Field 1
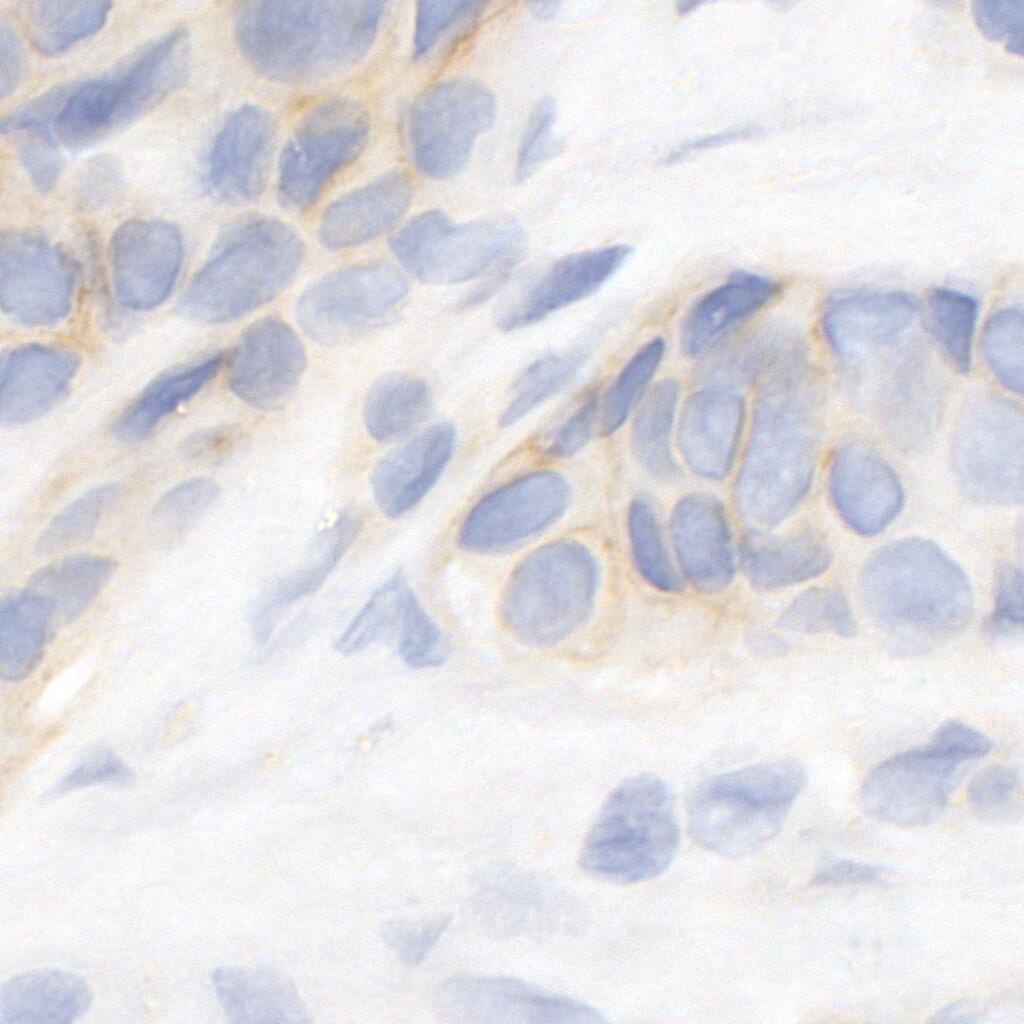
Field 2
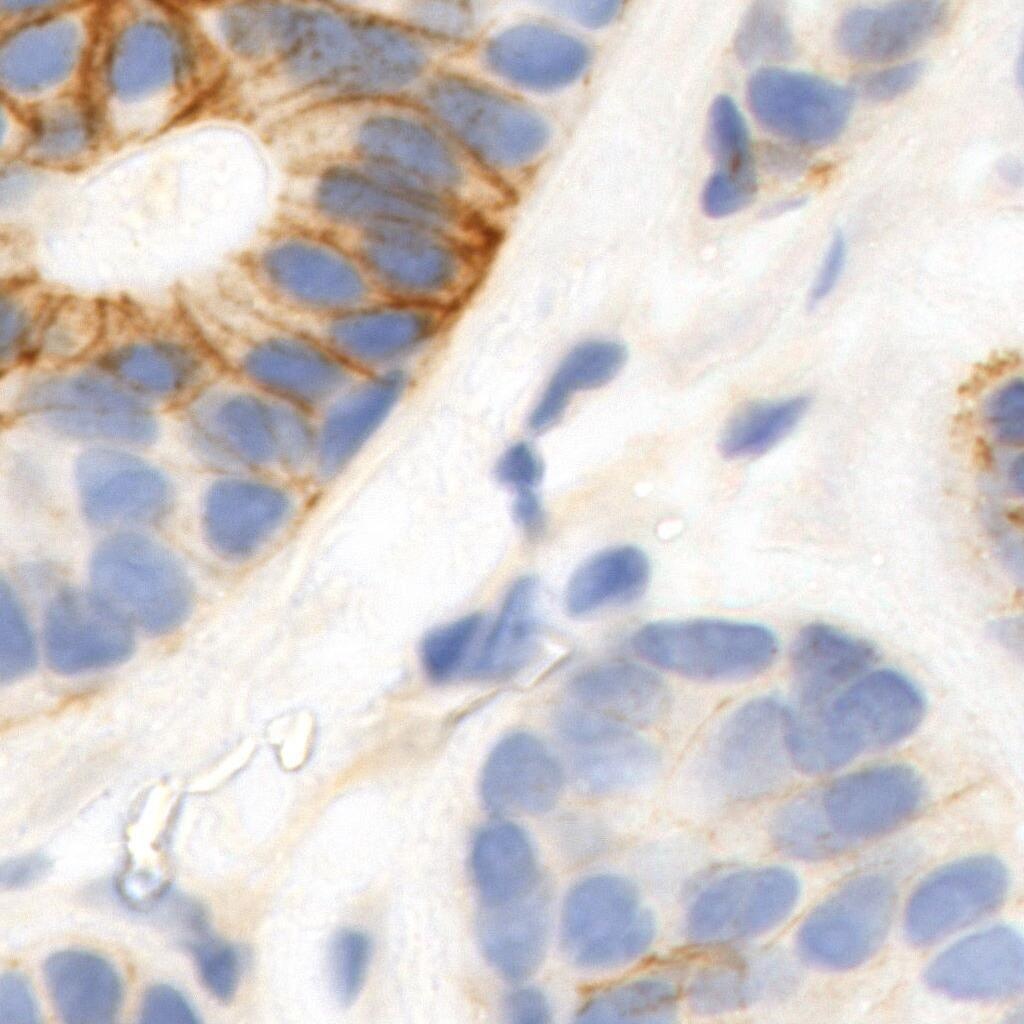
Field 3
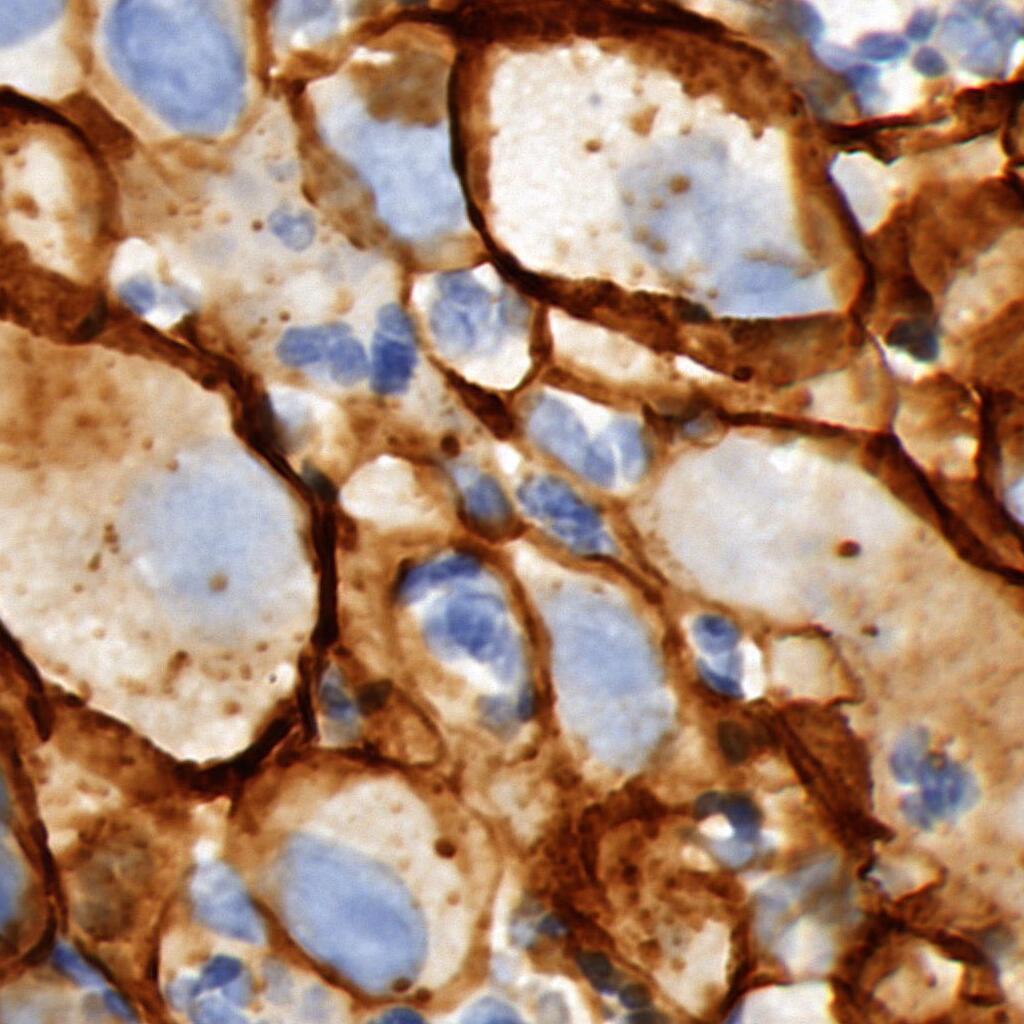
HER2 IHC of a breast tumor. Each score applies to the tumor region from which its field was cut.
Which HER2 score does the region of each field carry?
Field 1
The region scores 1+, which is negative.
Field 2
The region scores 2+, which is equivocal.
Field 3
The region scores 3+, which is positive.